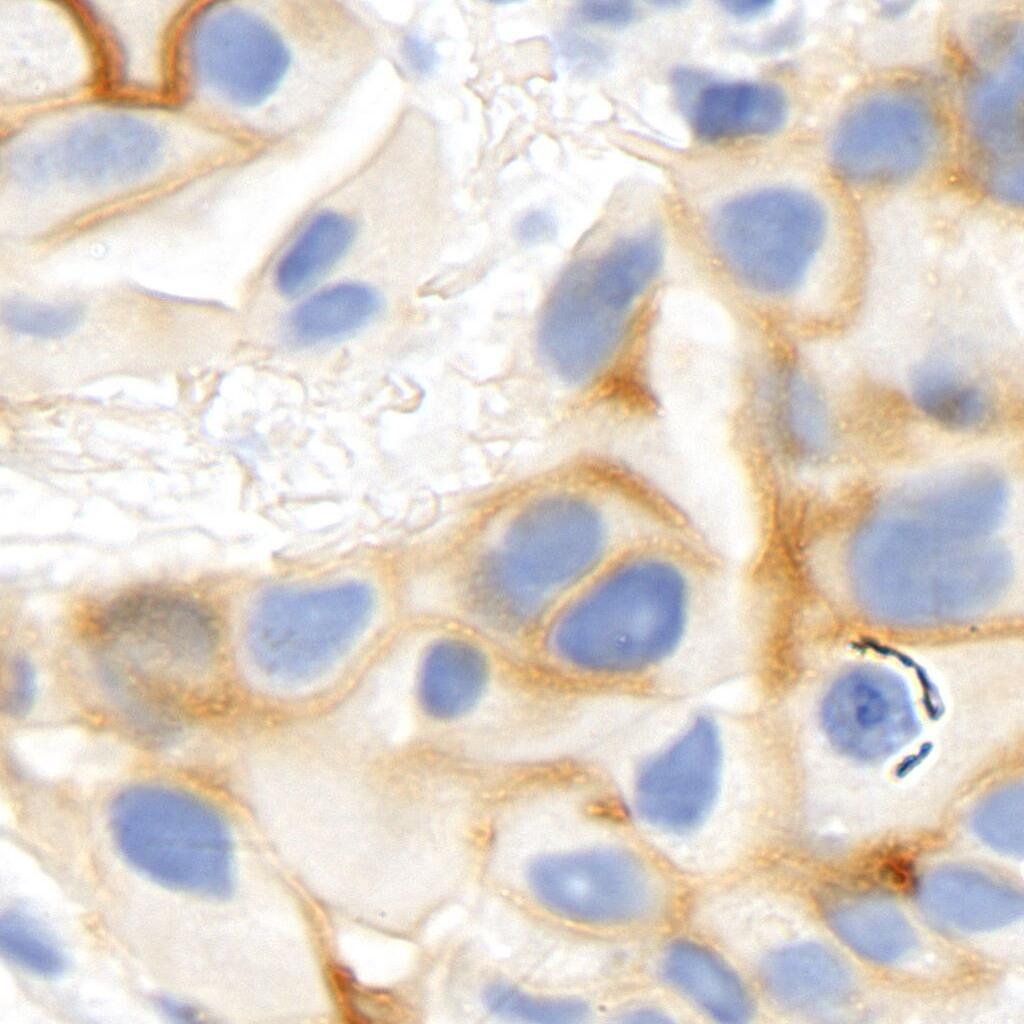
HER2 IHC of a breast tumor.
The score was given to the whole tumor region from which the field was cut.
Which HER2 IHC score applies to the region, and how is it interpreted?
The region scores 2+, which is equivocal.